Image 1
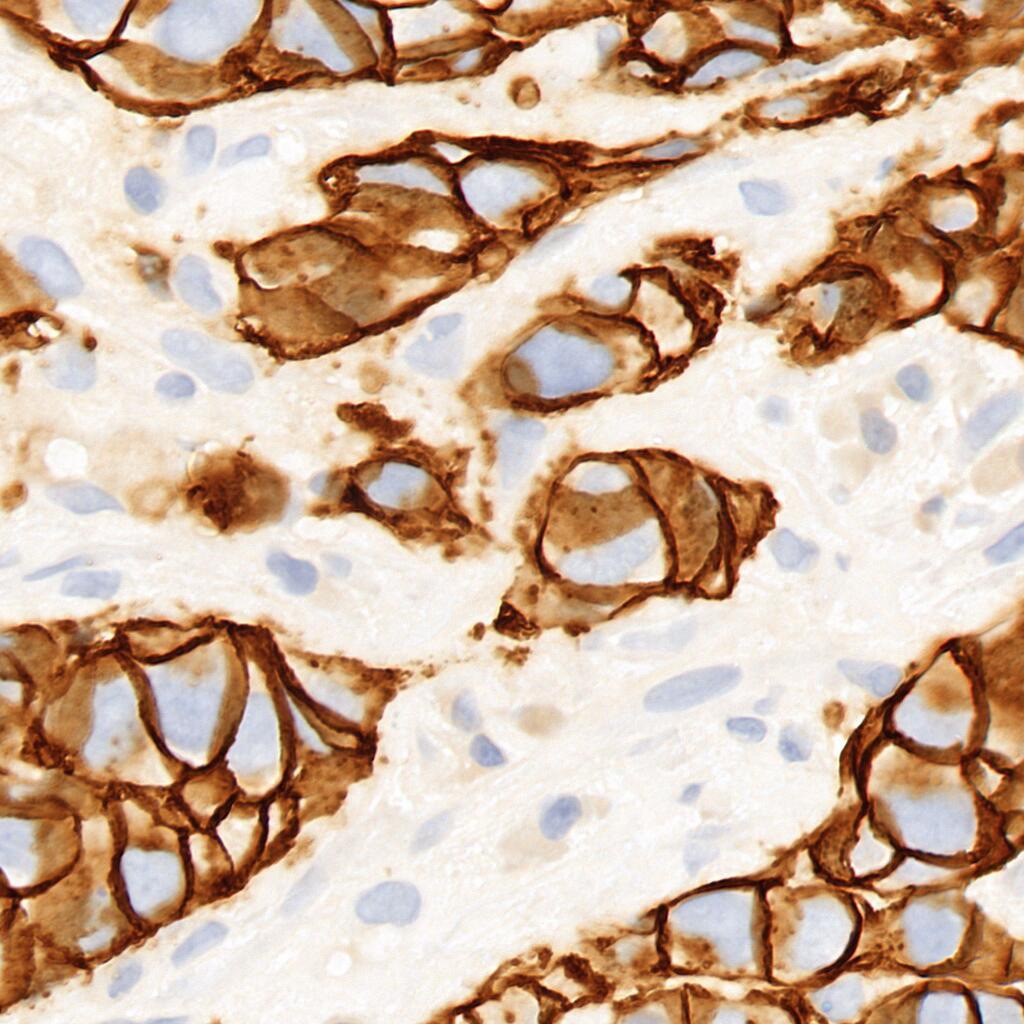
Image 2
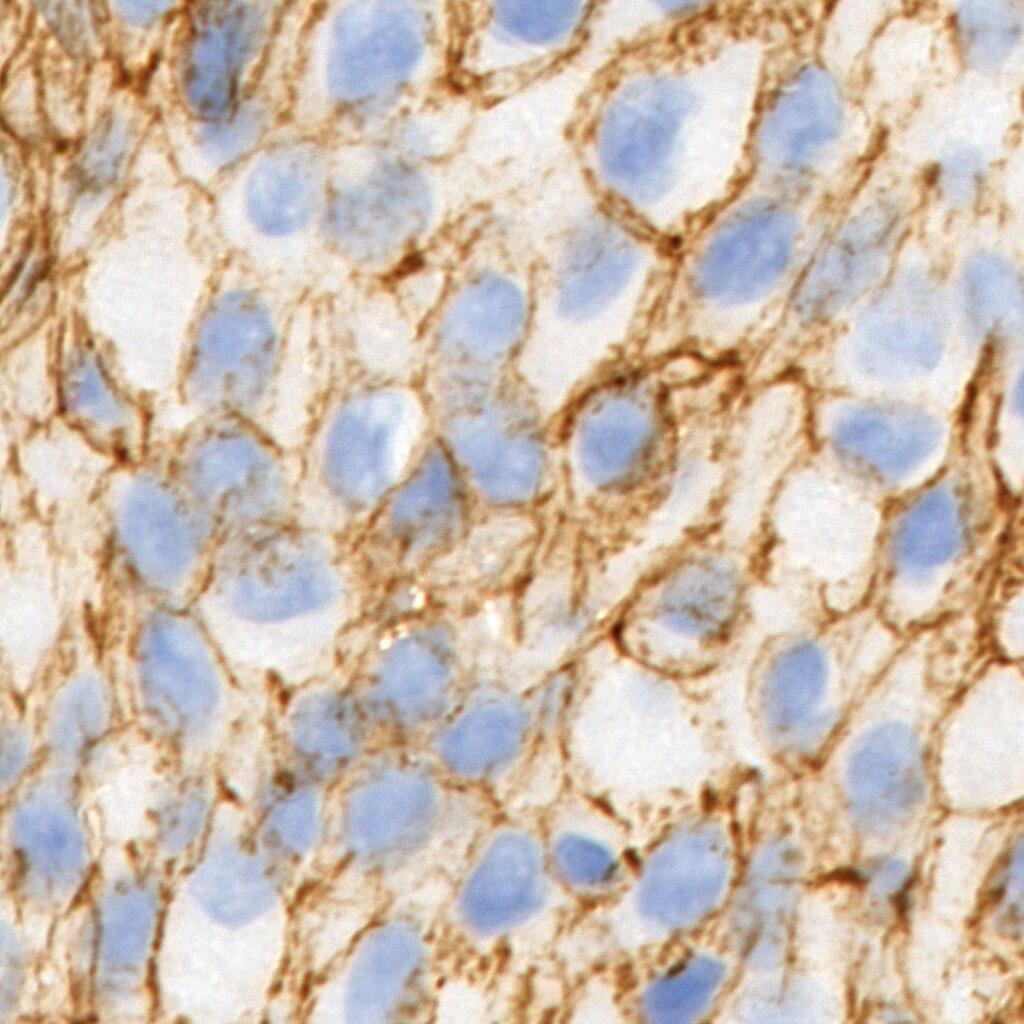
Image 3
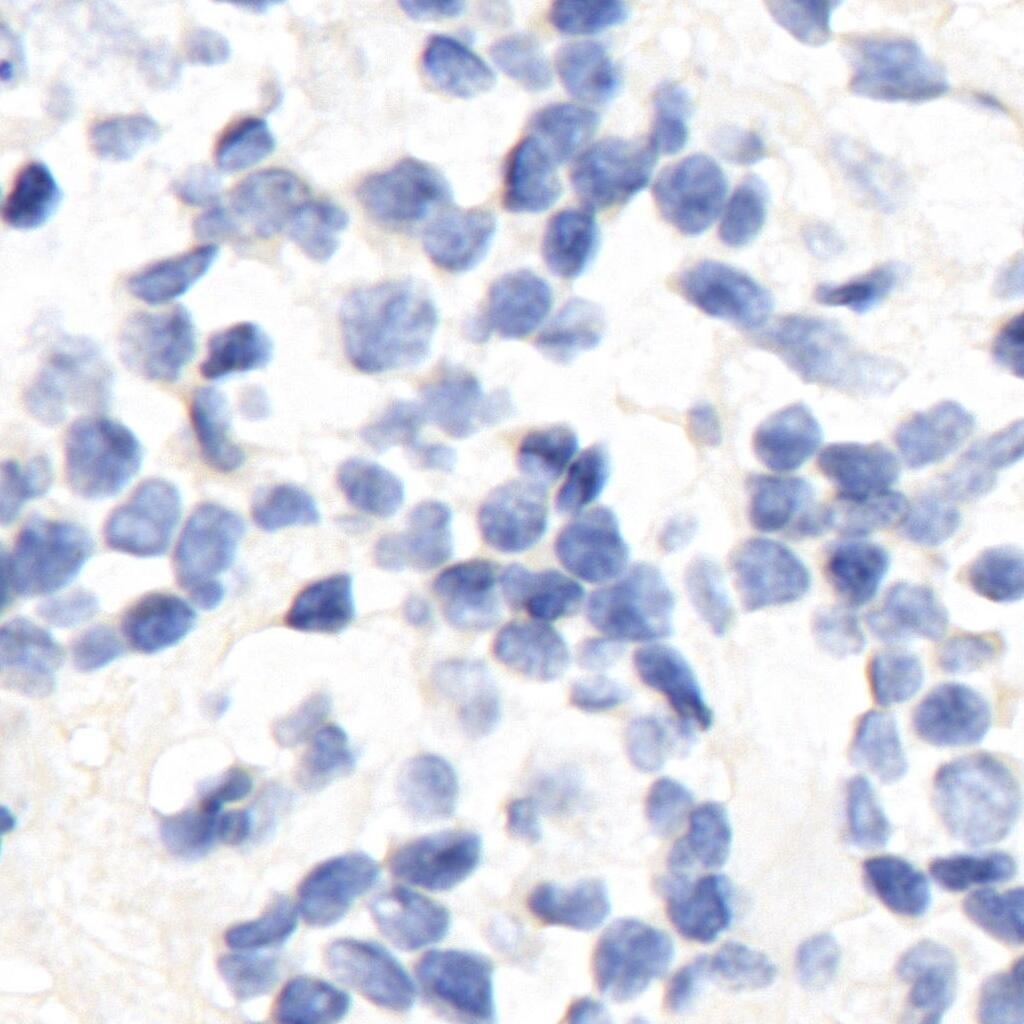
HER2 IHC of a breast tumor.
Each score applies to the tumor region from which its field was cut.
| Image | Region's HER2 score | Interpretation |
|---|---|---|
| 1 | 3+ | positive |
| 2 | 2+ | equivocal |
| 3 | 0 | negative |